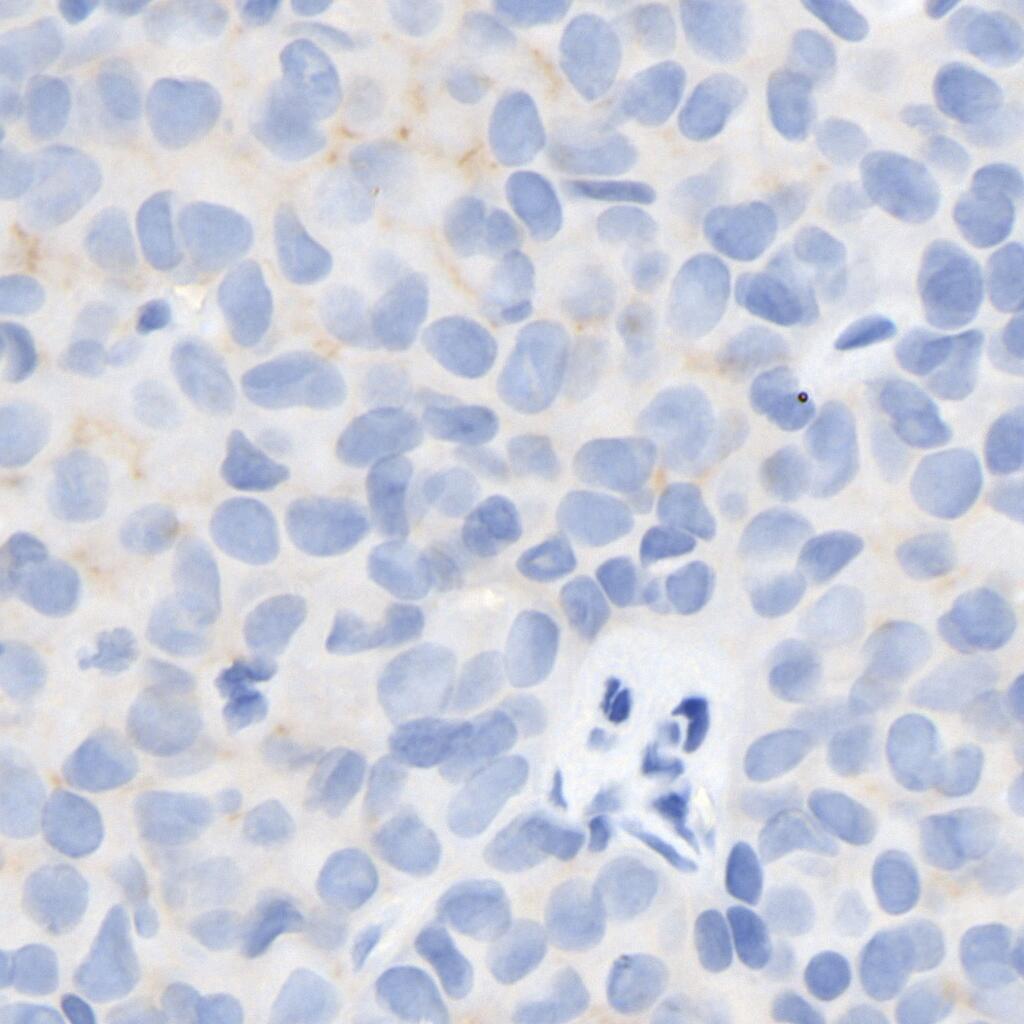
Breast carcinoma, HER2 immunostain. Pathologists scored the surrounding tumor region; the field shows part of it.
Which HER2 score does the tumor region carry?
HER2 score of the region: 0 (negative).